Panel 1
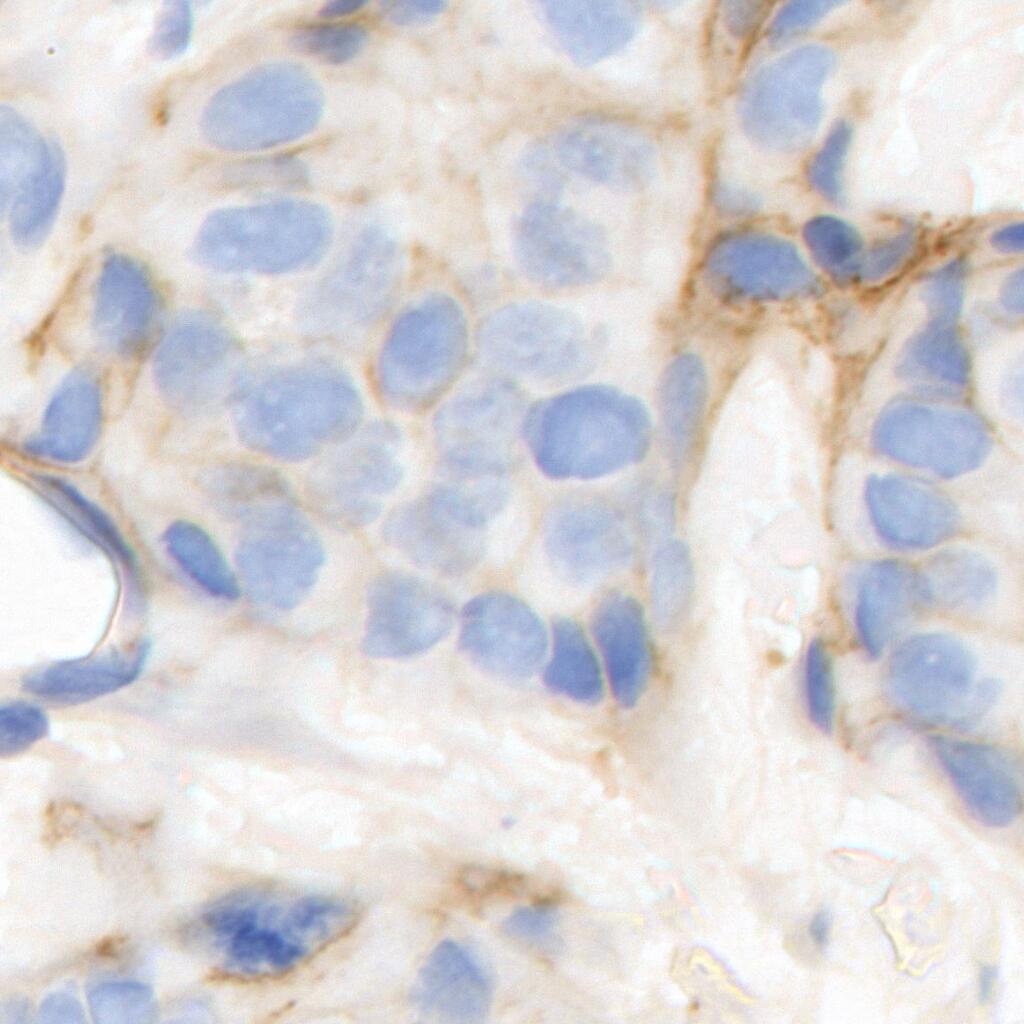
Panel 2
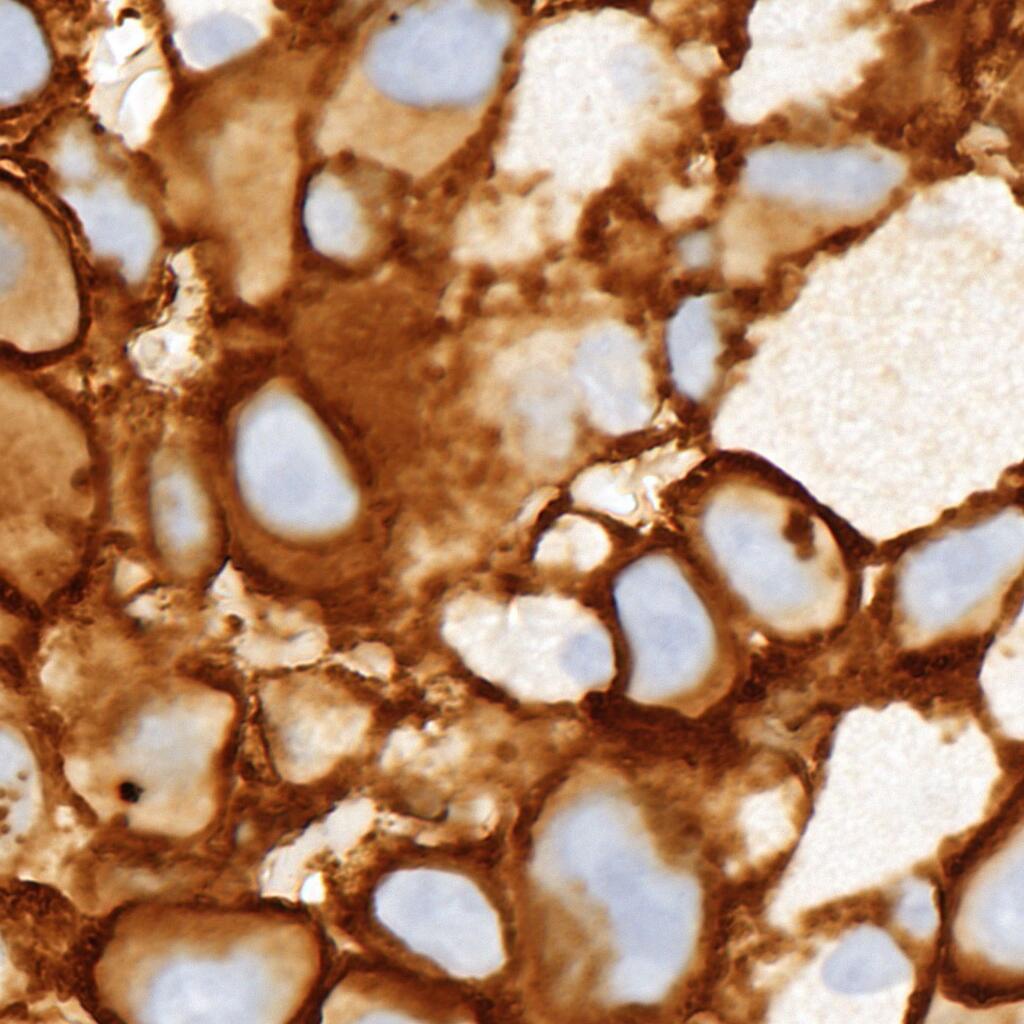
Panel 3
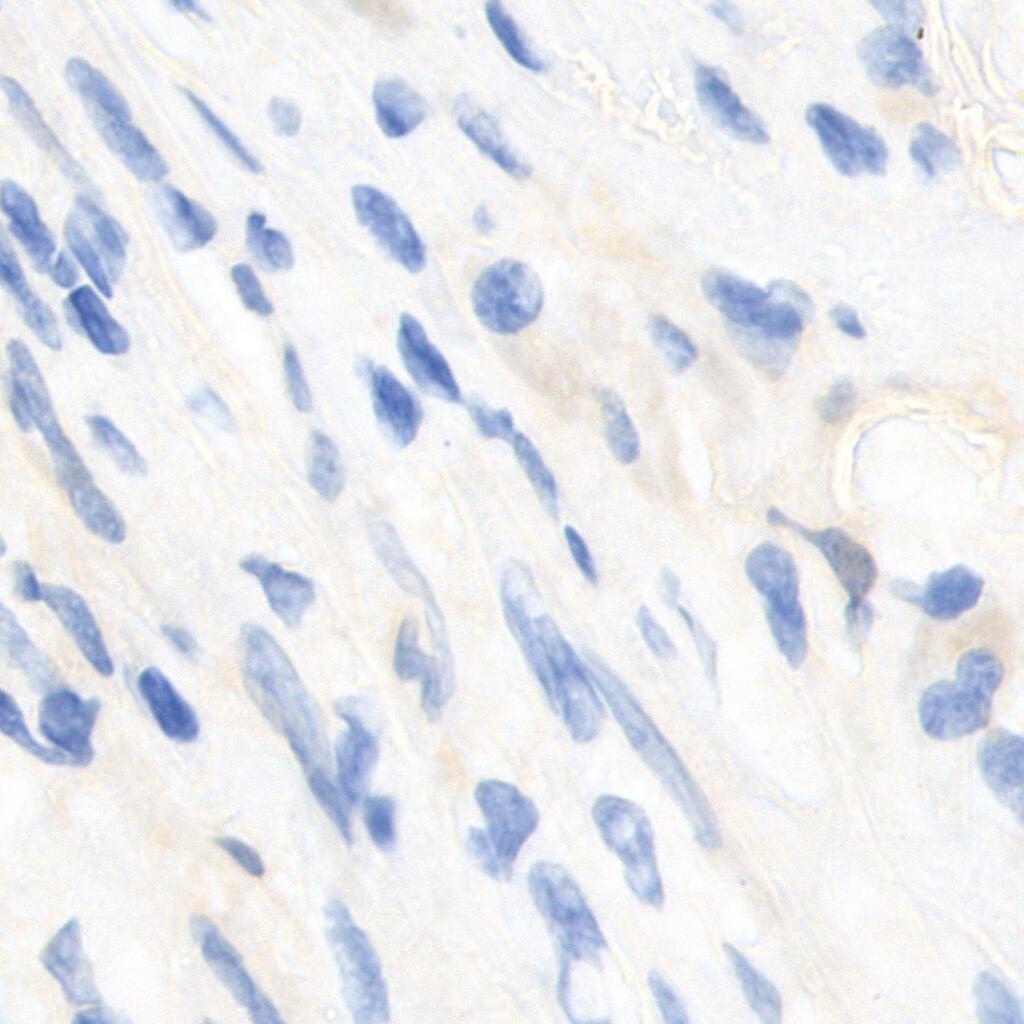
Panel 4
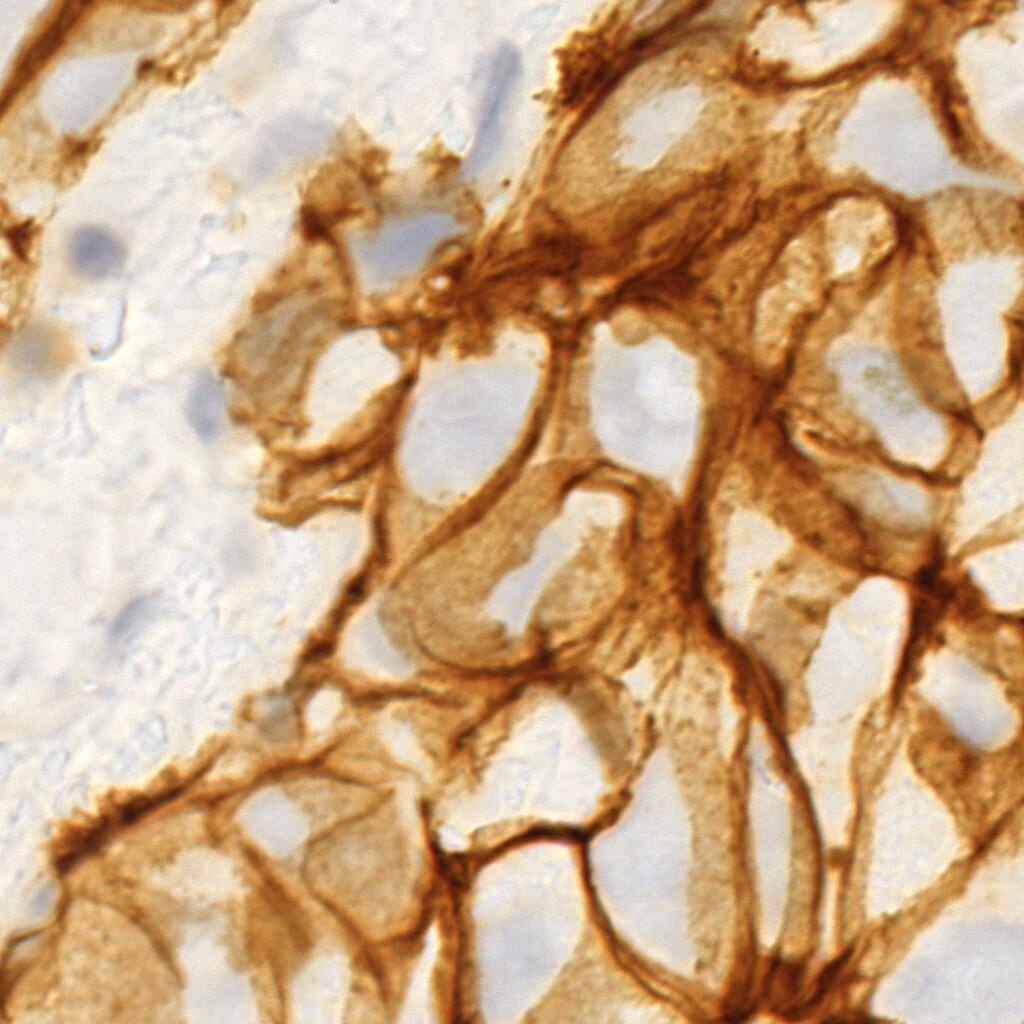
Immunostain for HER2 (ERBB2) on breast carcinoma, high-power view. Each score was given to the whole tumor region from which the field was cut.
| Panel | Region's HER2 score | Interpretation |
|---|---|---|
| 1 | 1+ | negative |
| 2 | 3+ | positive |
| 3 | 0 | negative |
| 4 | 3+ | positive |